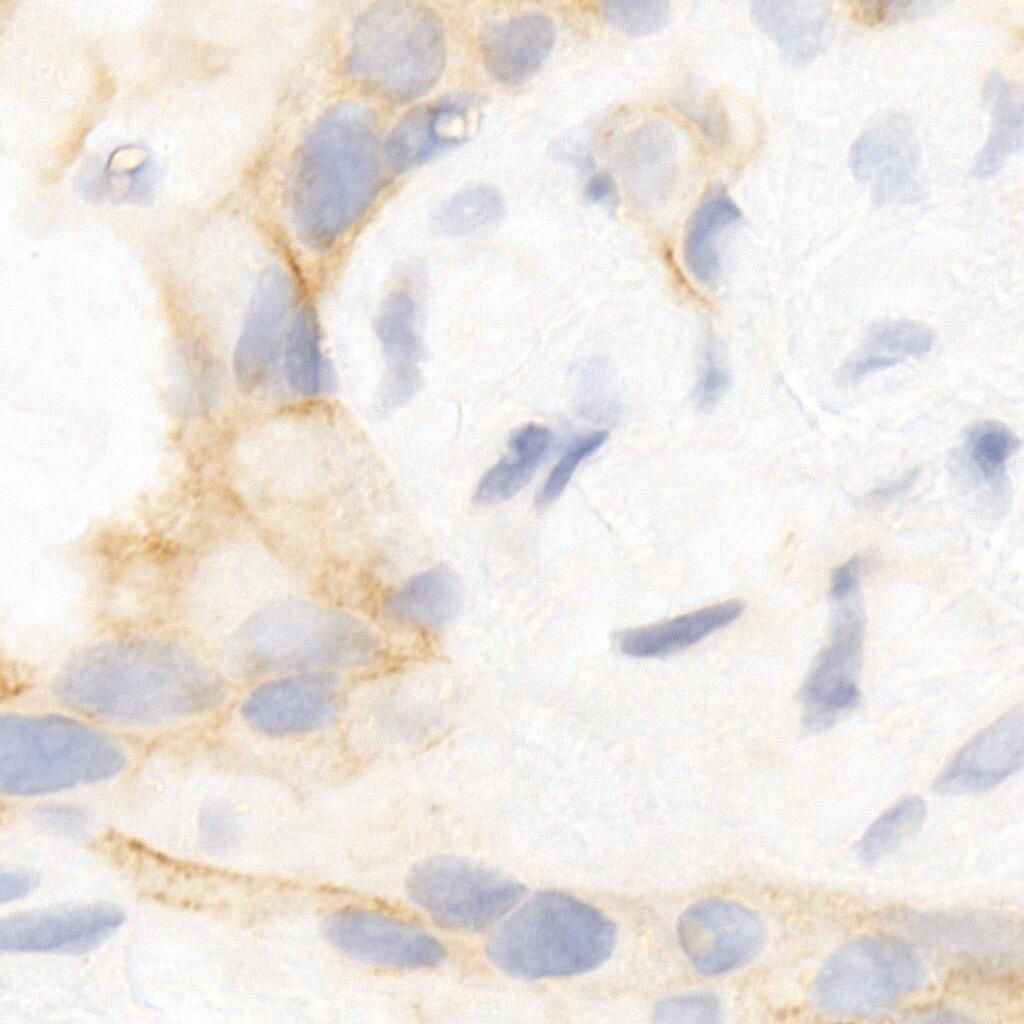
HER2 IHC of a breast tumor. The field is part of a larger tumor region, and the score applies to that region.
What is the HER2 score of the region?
IHC score of the tumor region: 1+, negative.